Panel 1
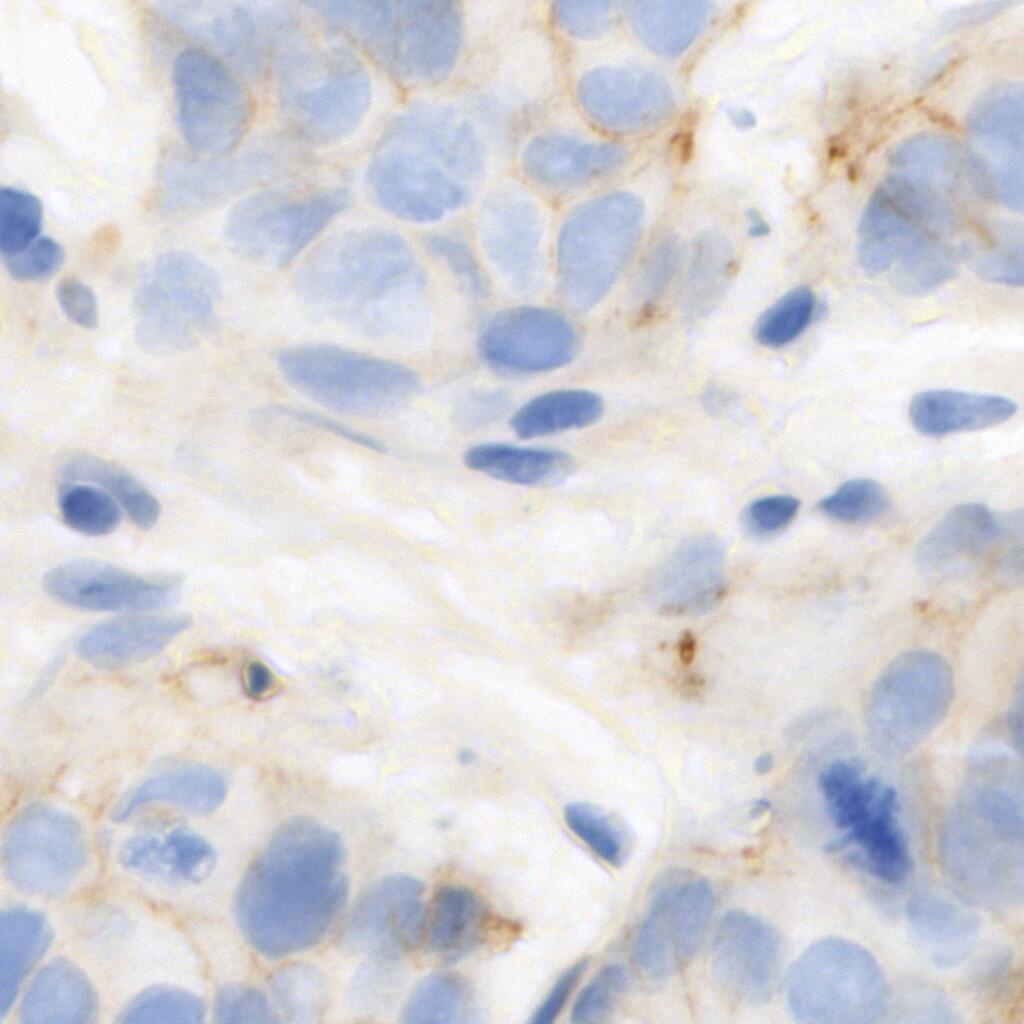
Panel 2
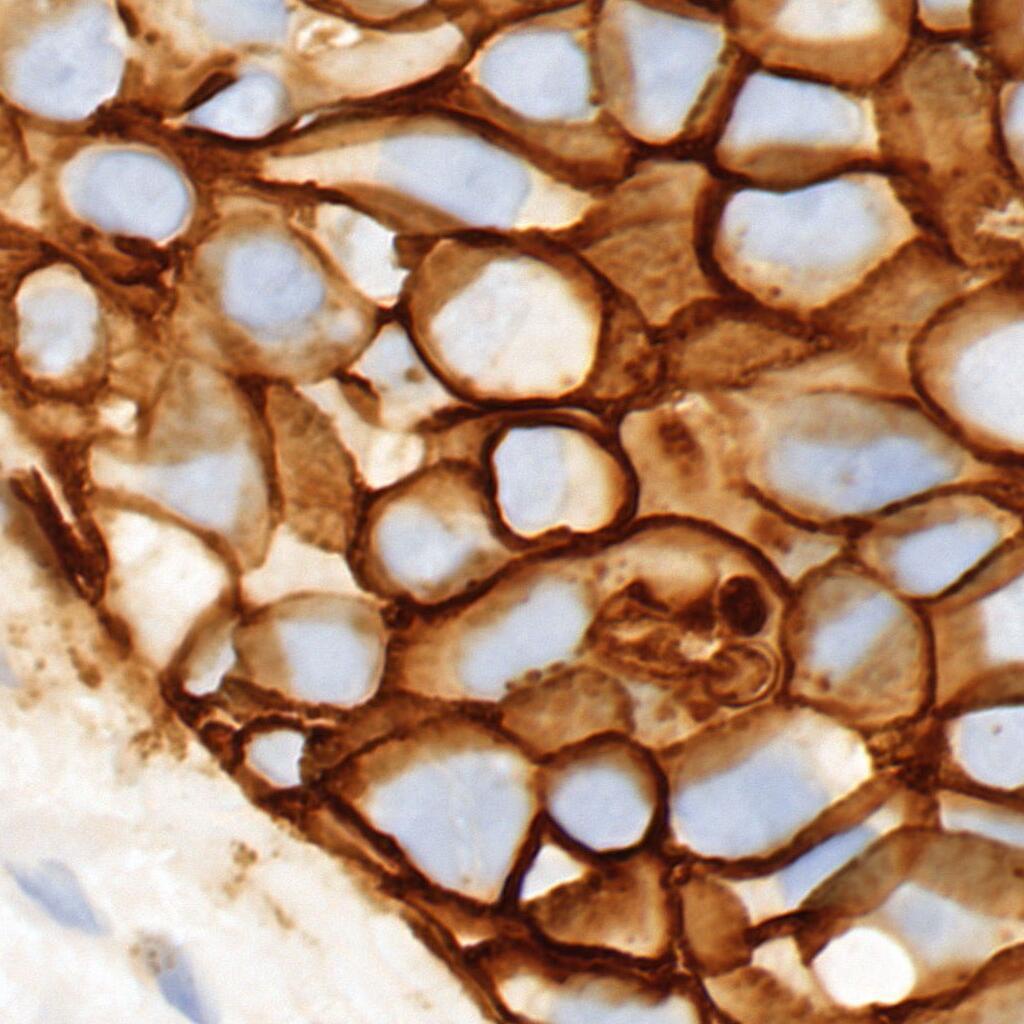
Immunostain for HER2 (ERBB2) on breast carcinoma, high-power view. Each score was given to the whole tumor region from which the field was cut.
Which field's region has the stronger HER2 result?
The region of Panel 2 (3+) scores higher than the region of Panel 1 (1+).
Panel 1: negative.
Panel 2: positive.